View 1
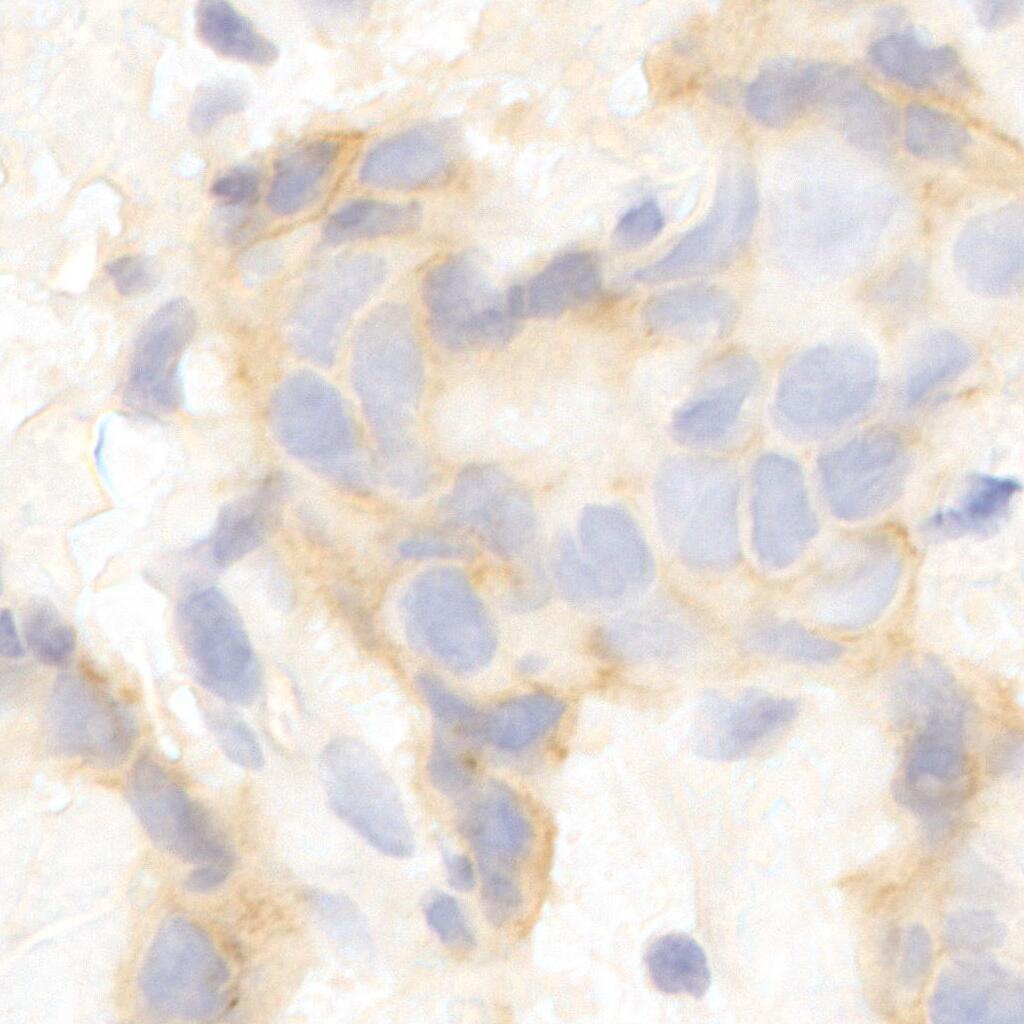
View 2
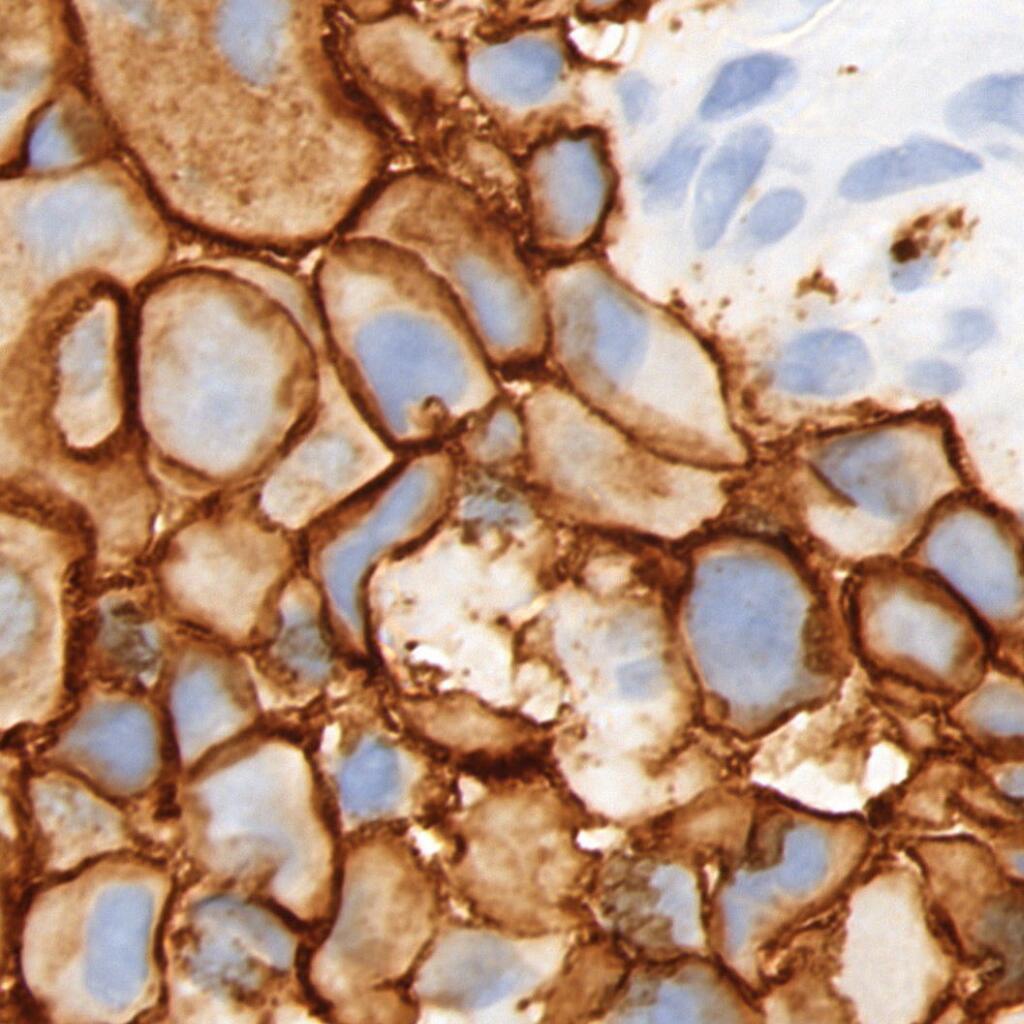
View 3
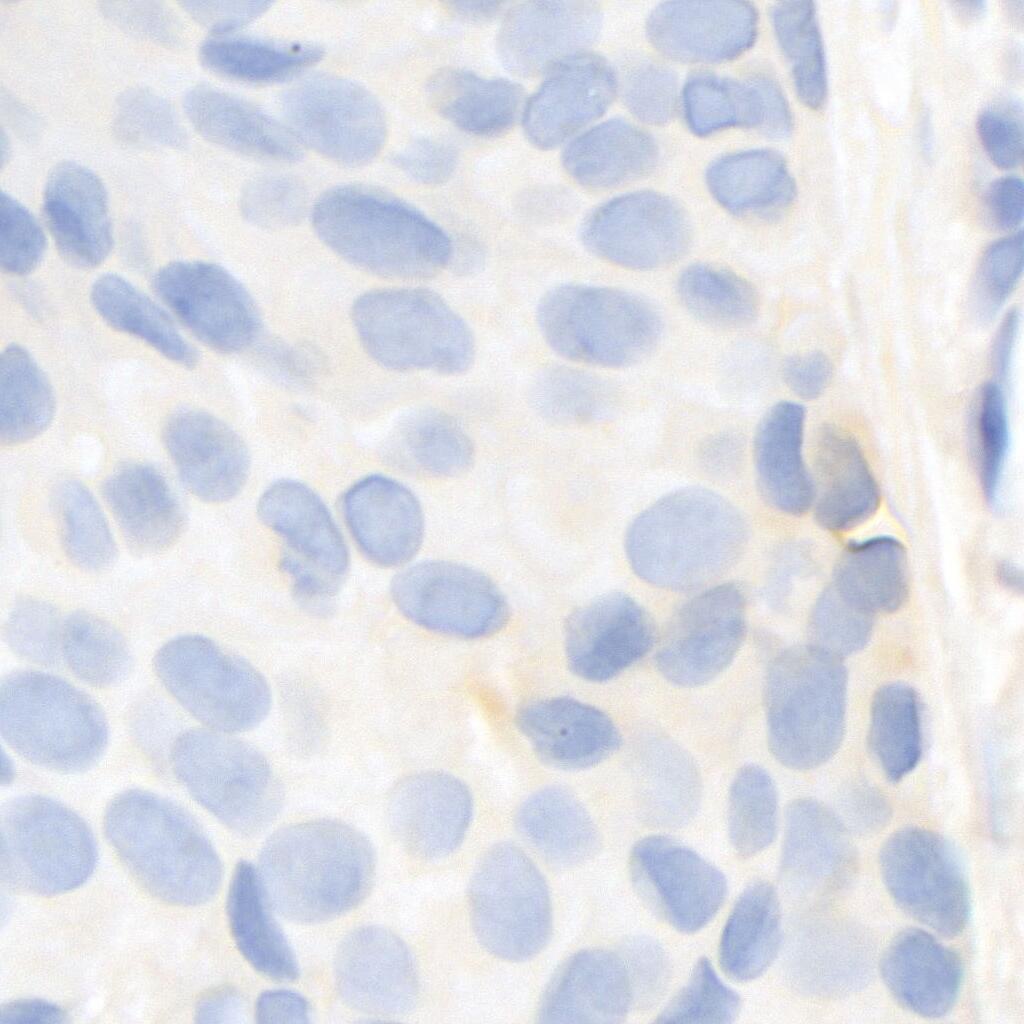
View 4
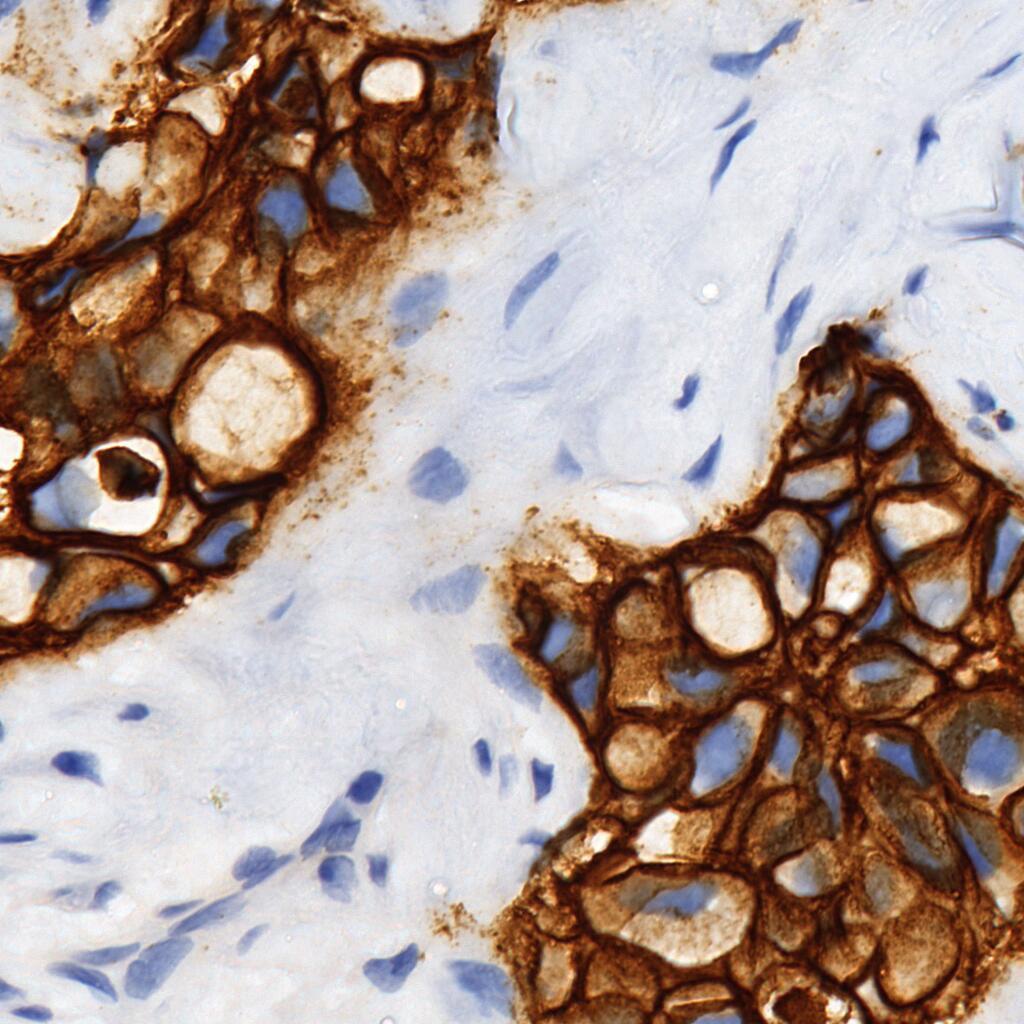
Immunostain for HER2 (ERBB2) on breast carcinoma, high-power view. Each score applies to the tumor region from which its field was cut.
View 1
Region's HER2 IHC score: 1+ (negative).
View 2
The region is positive for HER2 by immunohistochemistry (score 3+).
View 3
Region's HER2 IHC score: 0 (negative).
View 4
Region's HER2 IHC score: 3+, positive.